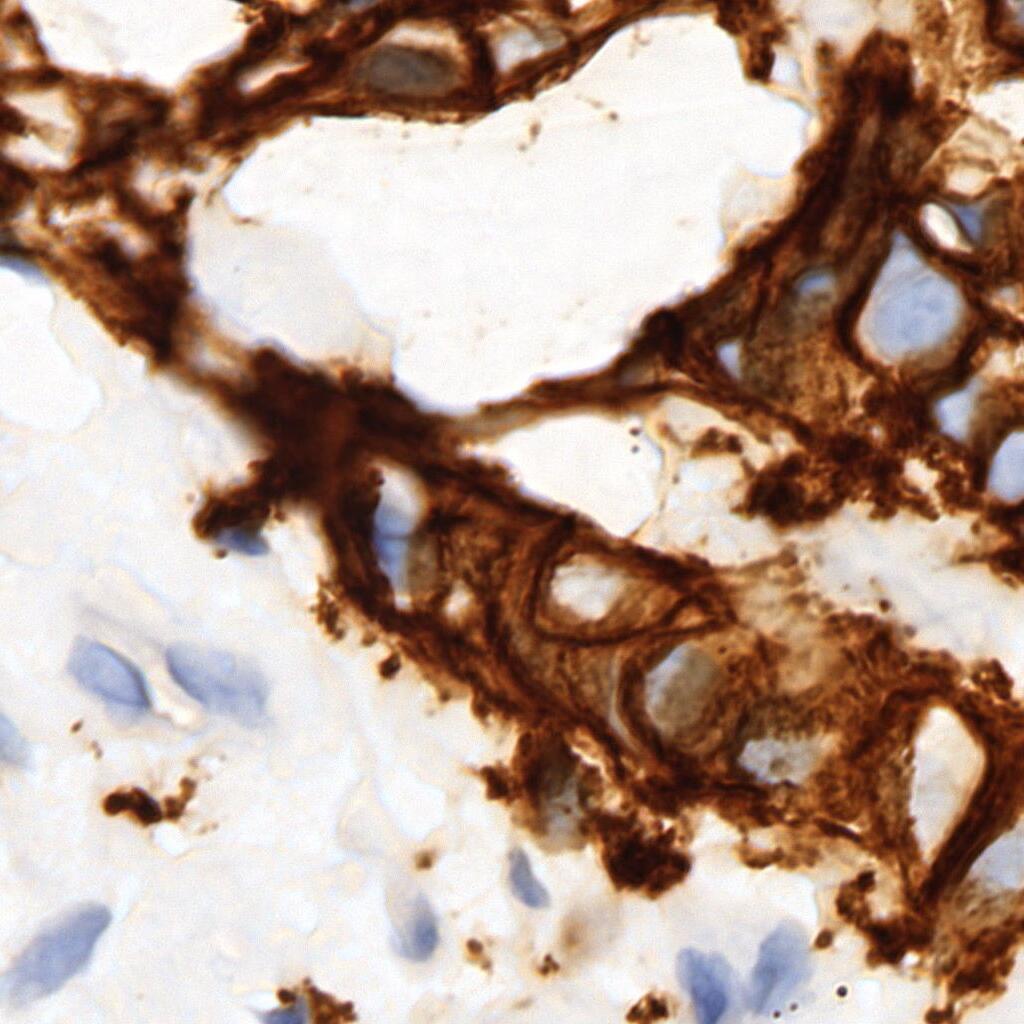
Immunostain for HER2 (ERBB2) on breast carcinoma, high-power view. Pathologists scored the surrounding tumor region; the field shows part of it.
{"region_her2_score": "3+", "interpretation": "positive"}